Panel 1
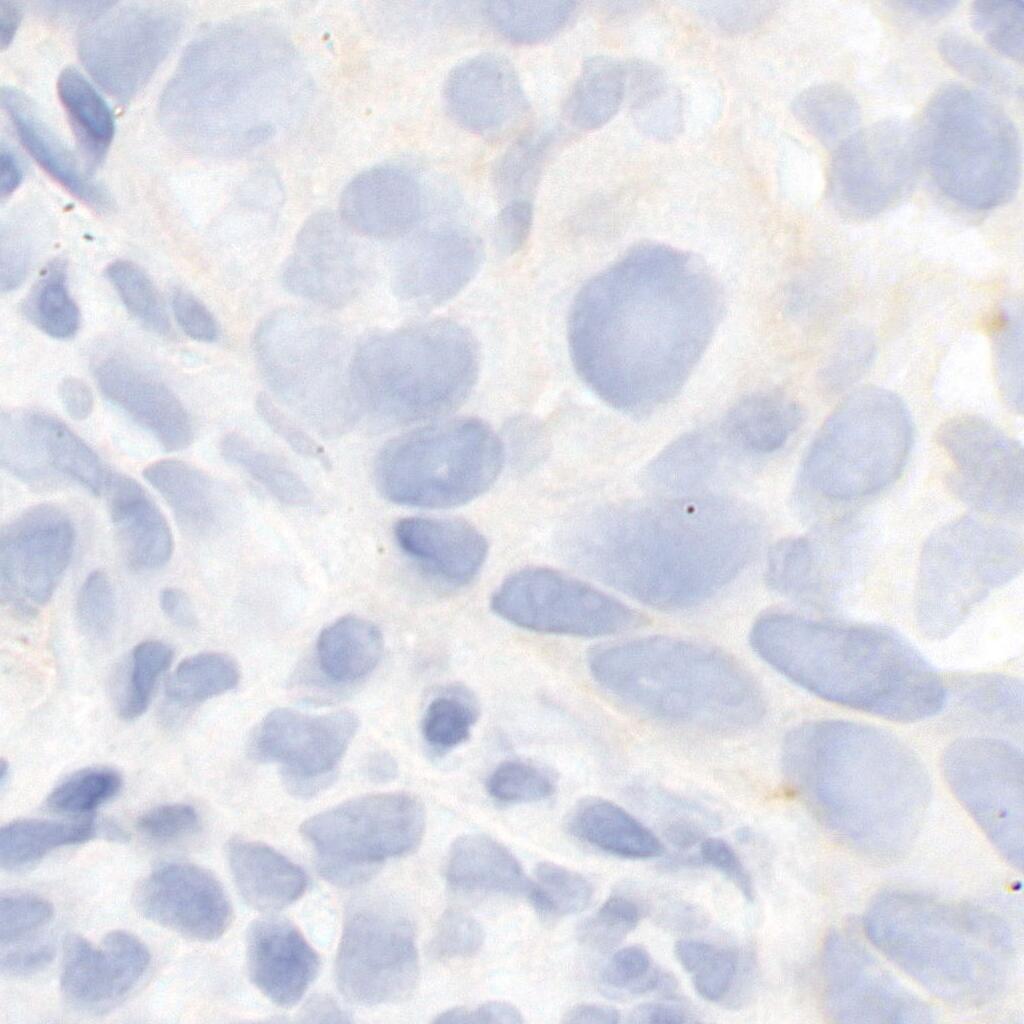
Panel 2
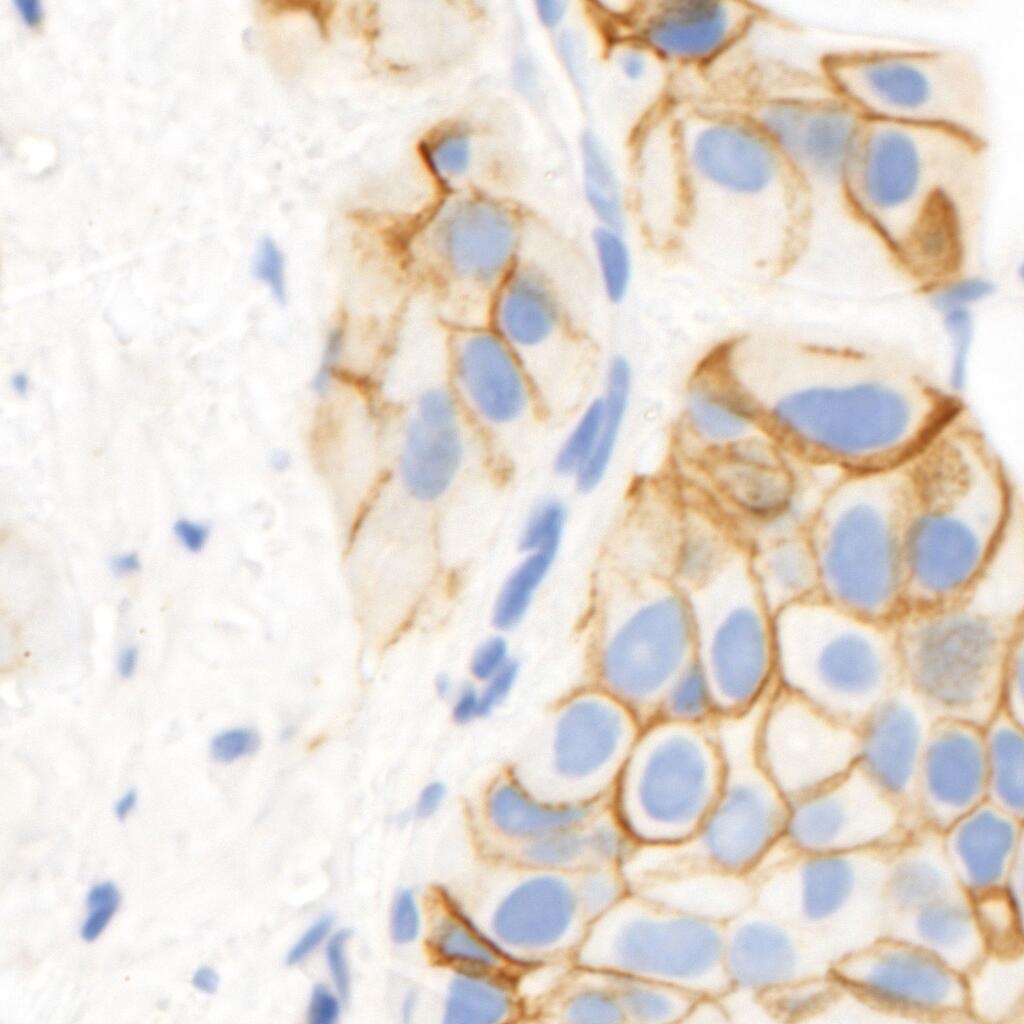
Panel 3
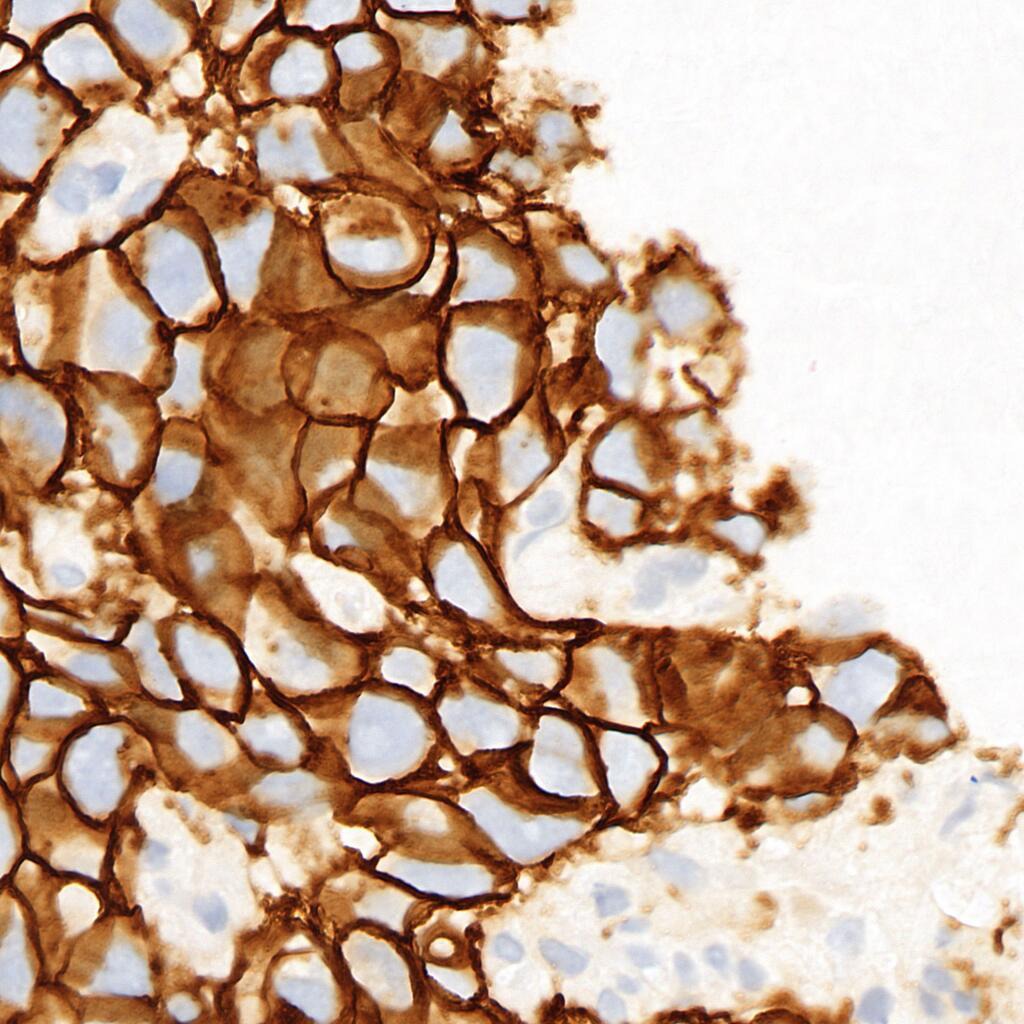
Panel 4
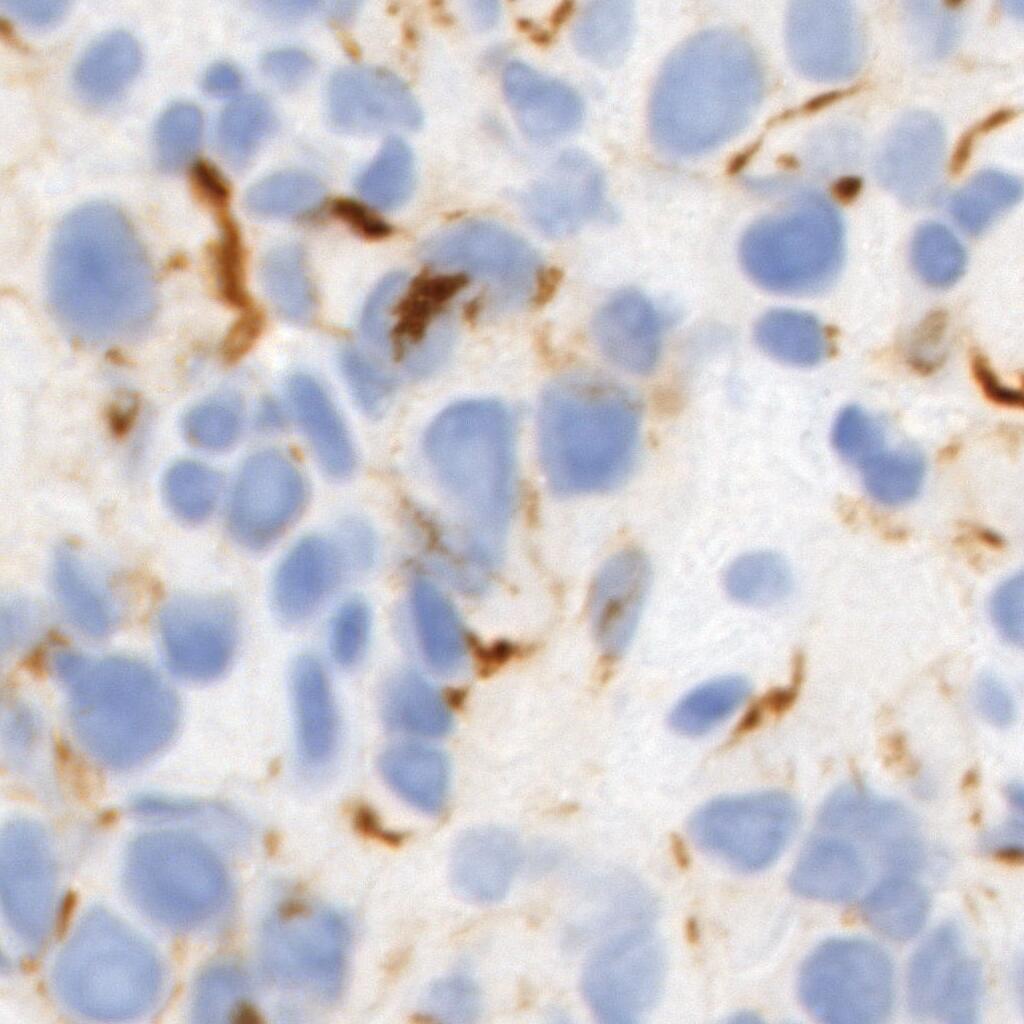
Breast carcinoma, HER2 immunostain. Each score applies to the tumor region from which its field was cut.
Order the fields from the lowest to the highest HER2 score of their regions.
Panel 1 (0), Panel 4 (1+), Panel 2 (2+), Panel 3 (3+).
Panel 1: negative.
Panel 2: equivocal.
Panel 3: positive.
Panel 4: negative.